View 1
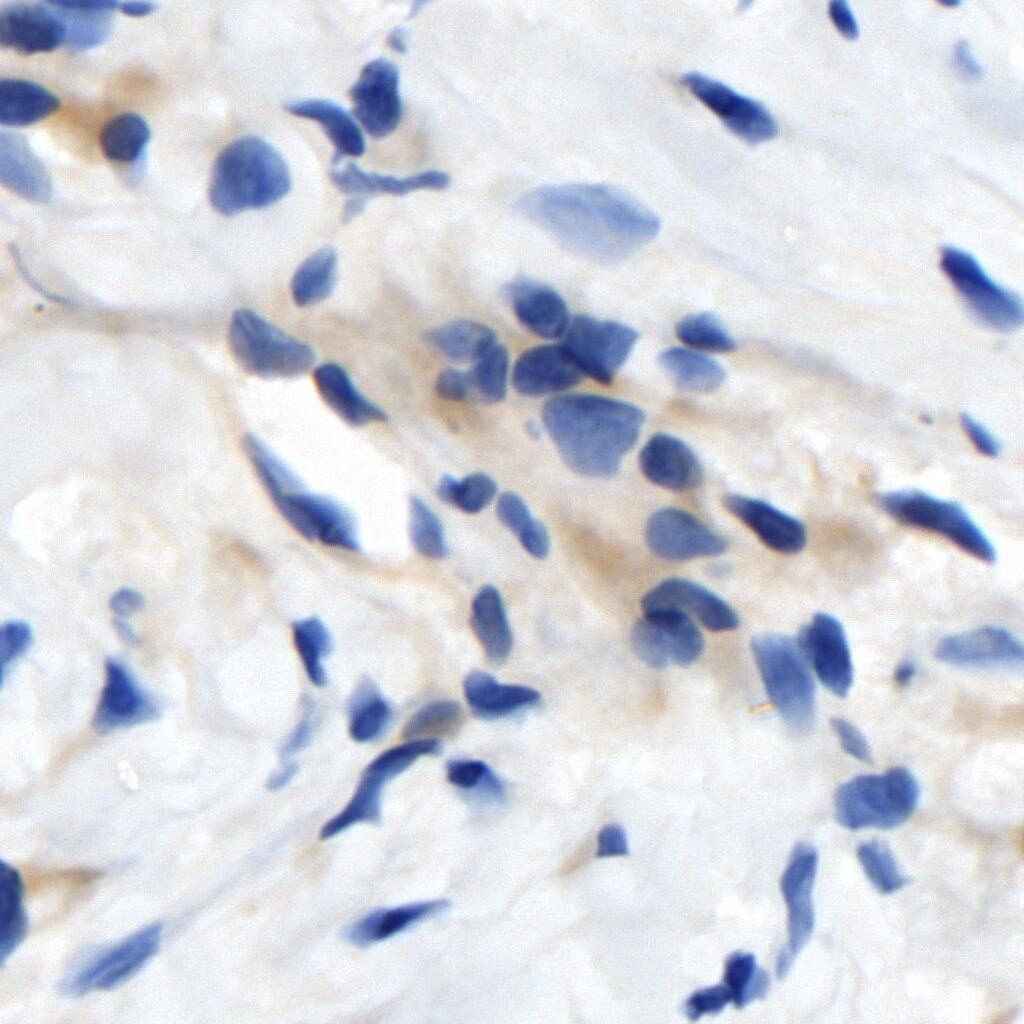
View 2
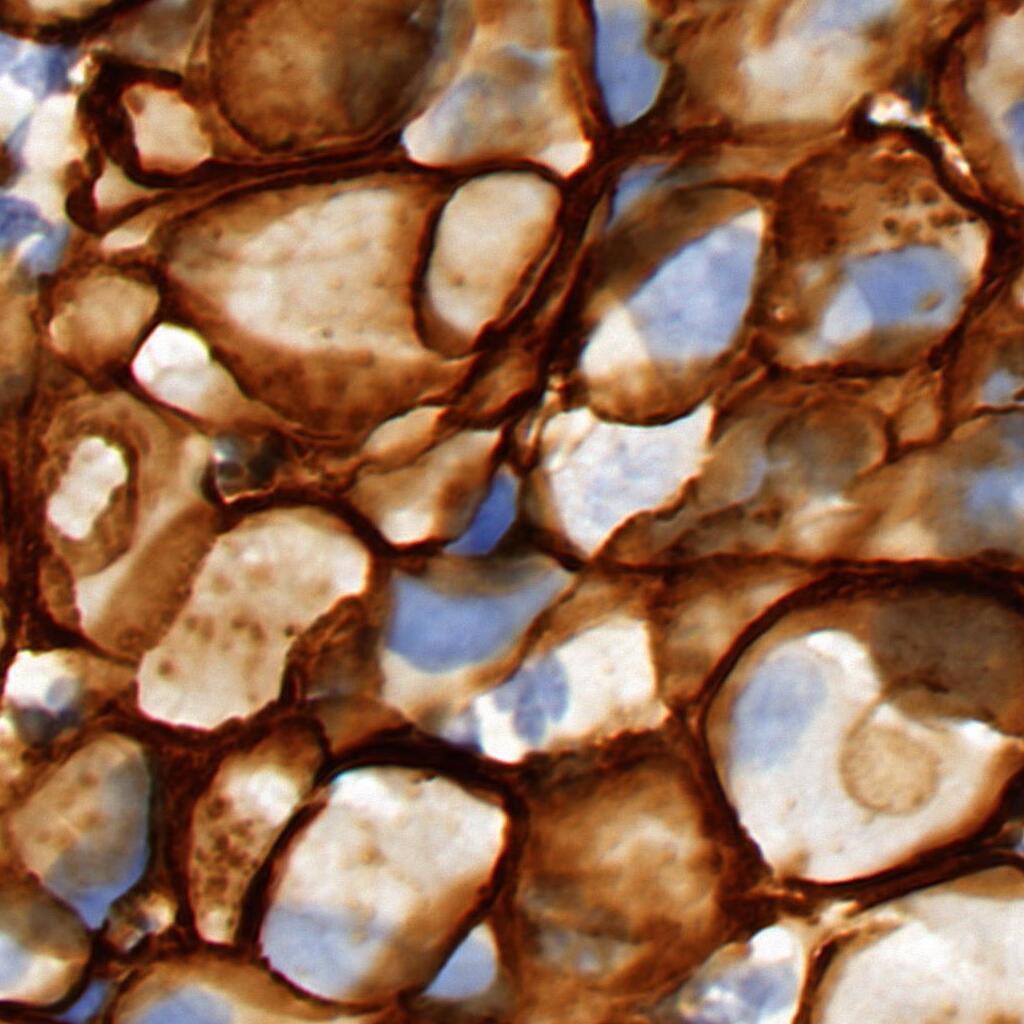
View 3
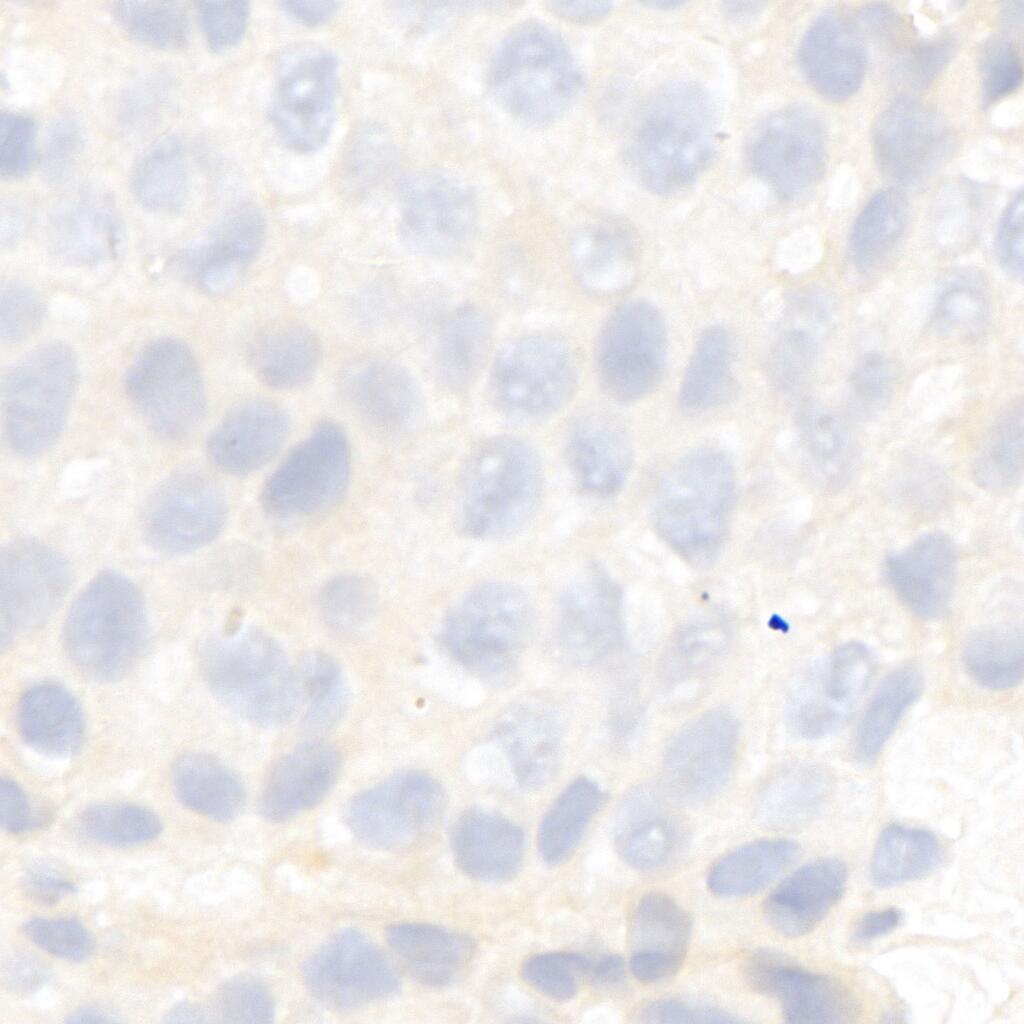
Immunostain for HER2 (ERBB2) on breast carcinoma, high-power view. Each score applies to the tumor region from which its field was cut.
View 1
The region is negative for HER2 by immunohistochemistry (score 0).
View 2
The region is positive for HER2 by immunohistochemistry (score 3+).
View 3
IHC score of the tumor region: 0 (negative).